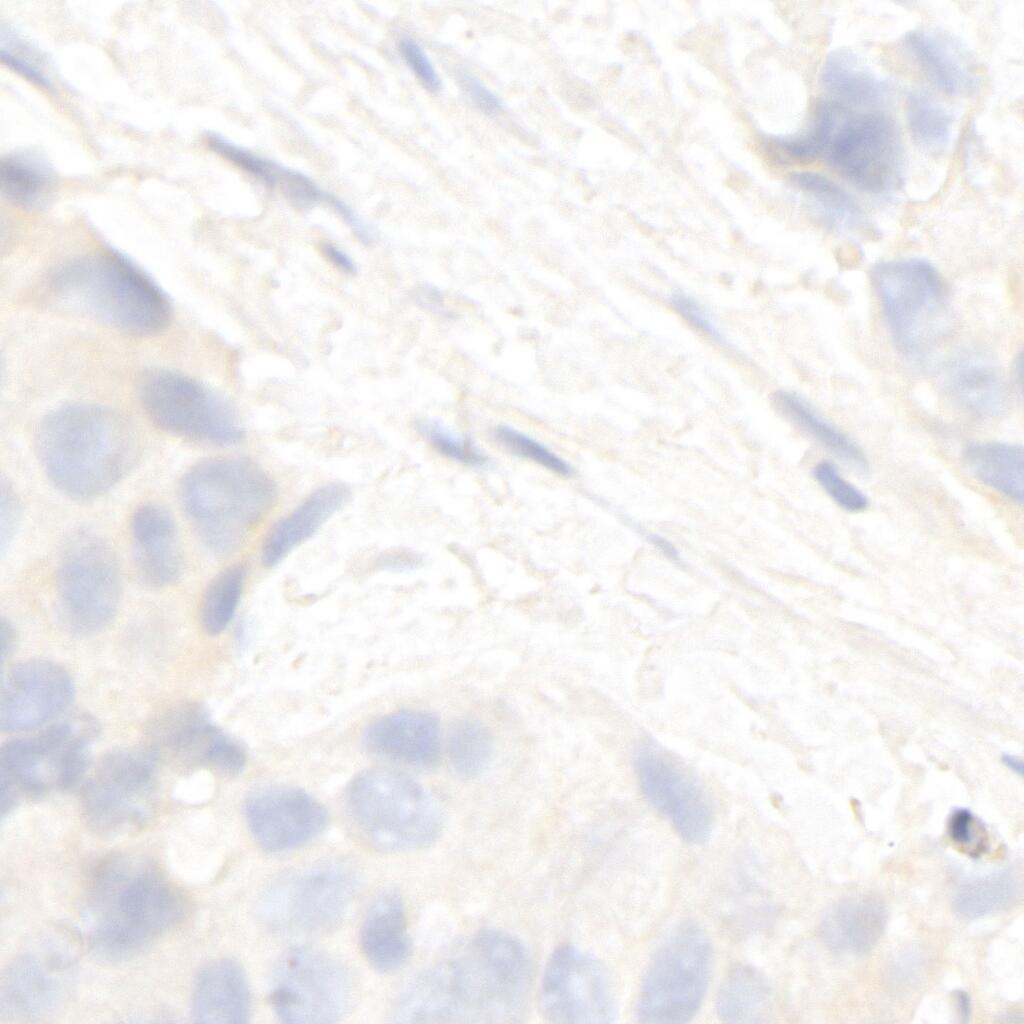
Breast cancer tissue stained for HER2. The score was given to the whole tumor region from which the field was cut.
Region's HER2 IHC score: 0
Interpretation: negative